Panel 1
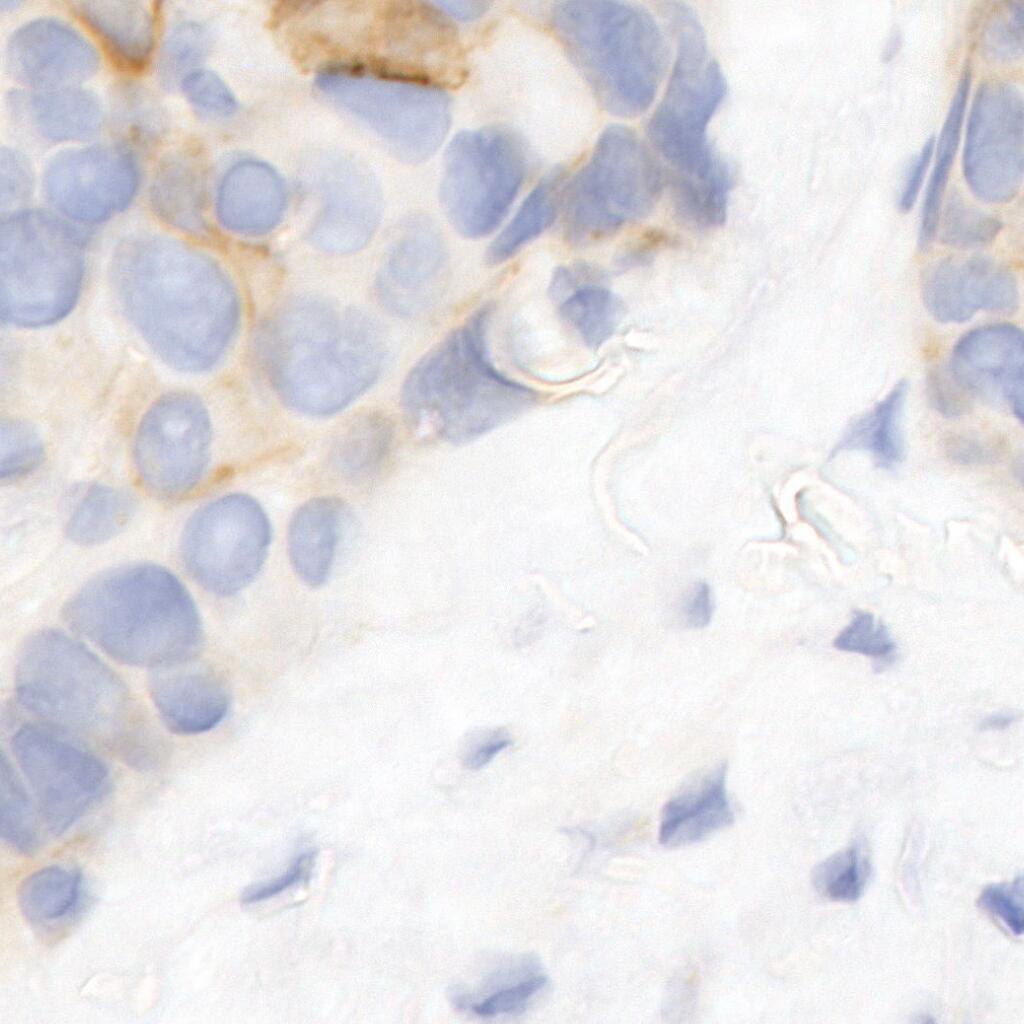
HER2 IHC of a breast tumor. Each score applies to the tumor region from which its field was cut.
HER2 score of the region: 1+, negative.
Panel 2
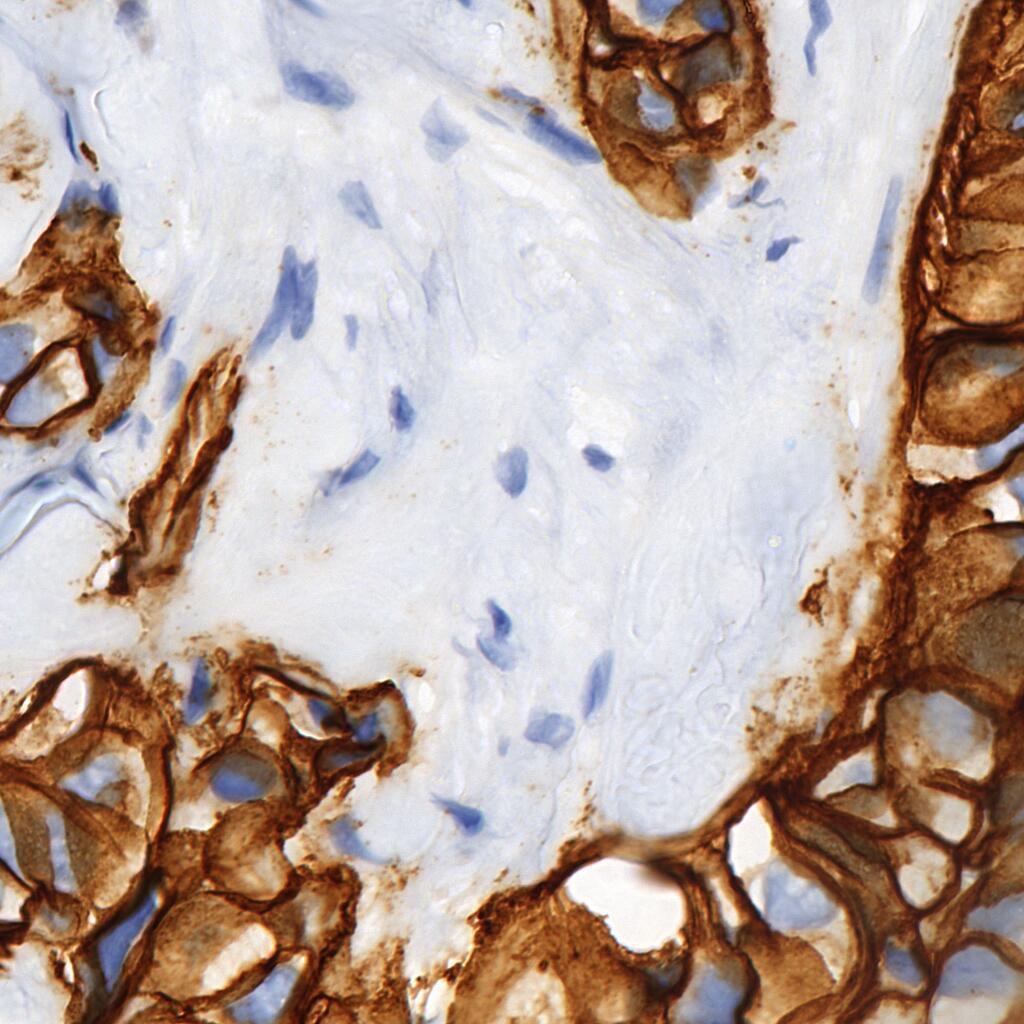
The region scores 3+, a score defined as strong, complete circumferential membrane staining in more than 10% of tumor cells. The result is positive.
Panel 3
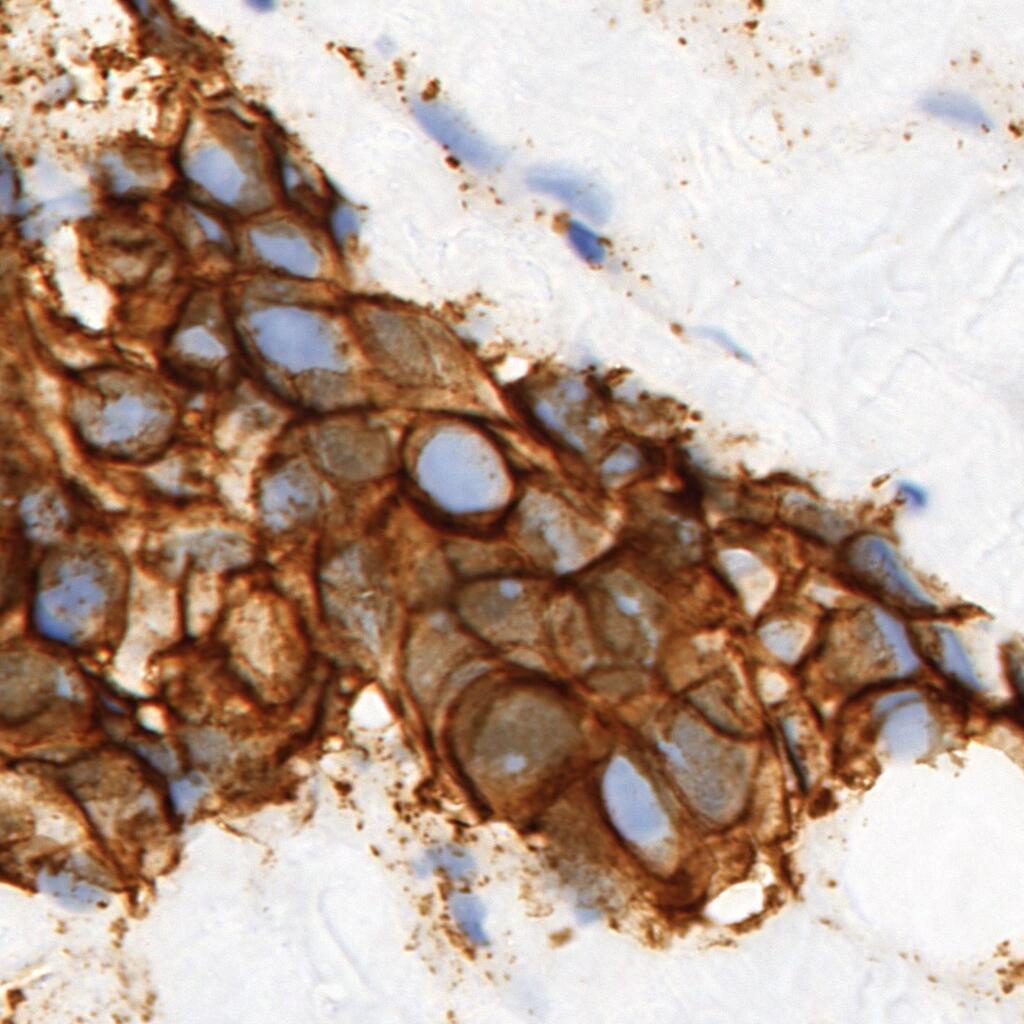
The region is positive for HER2 by immunohistochemistry (score 3+).
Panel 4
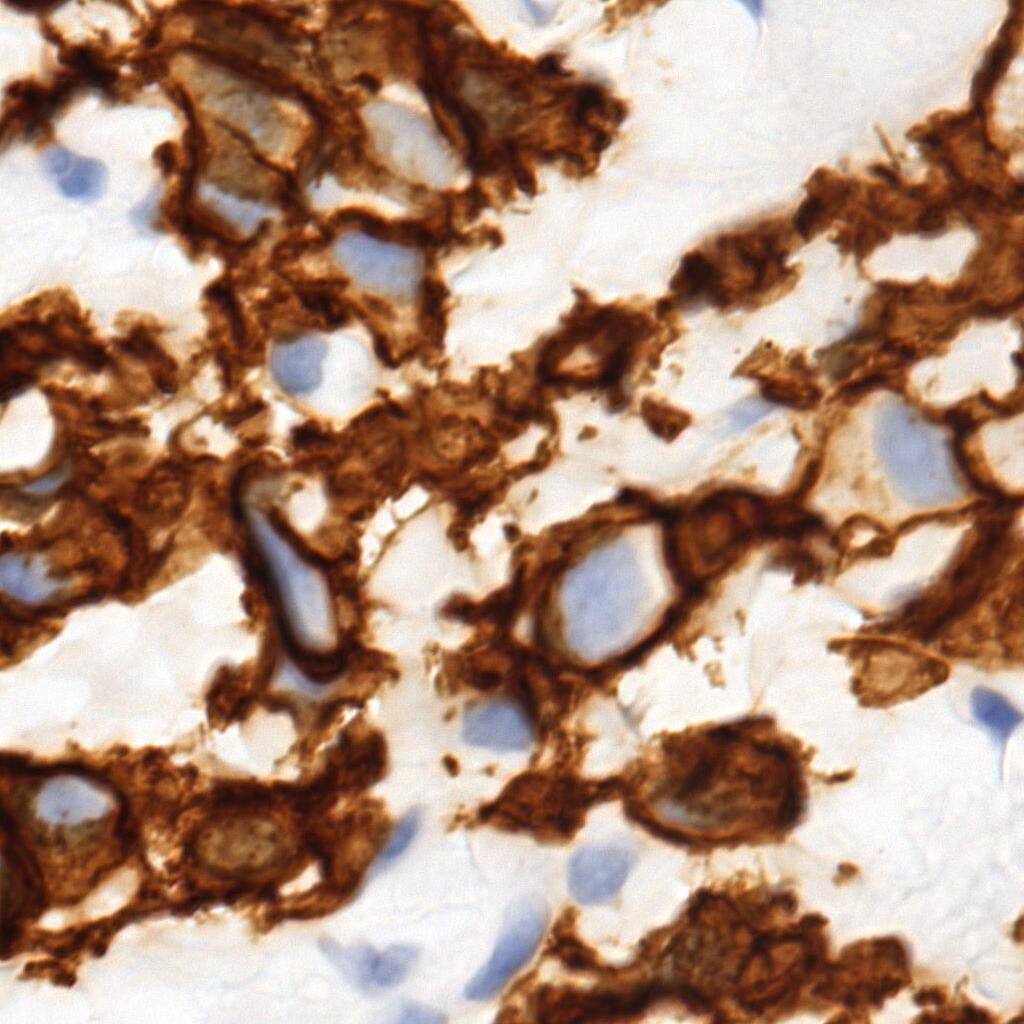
The region scores 3+, a score defined as strong, complete circumferential membrane staining in more than 10% of tumor cells. The result is positive.